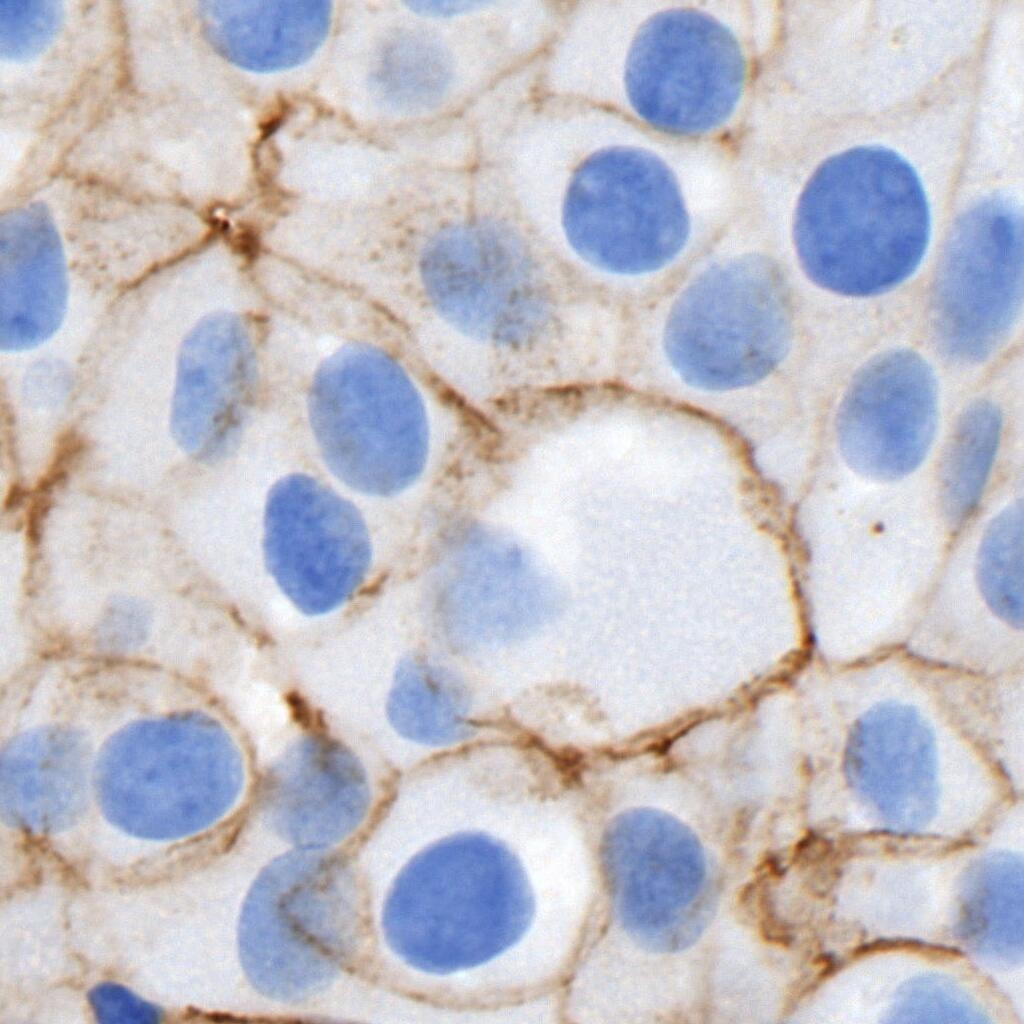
HER2 immunohistochemistry of breast cancer at high magnification.
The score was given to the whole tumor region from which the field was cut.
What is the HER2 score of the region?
The region is equivocal for HER2 by immunohistochemistry (score 2+).